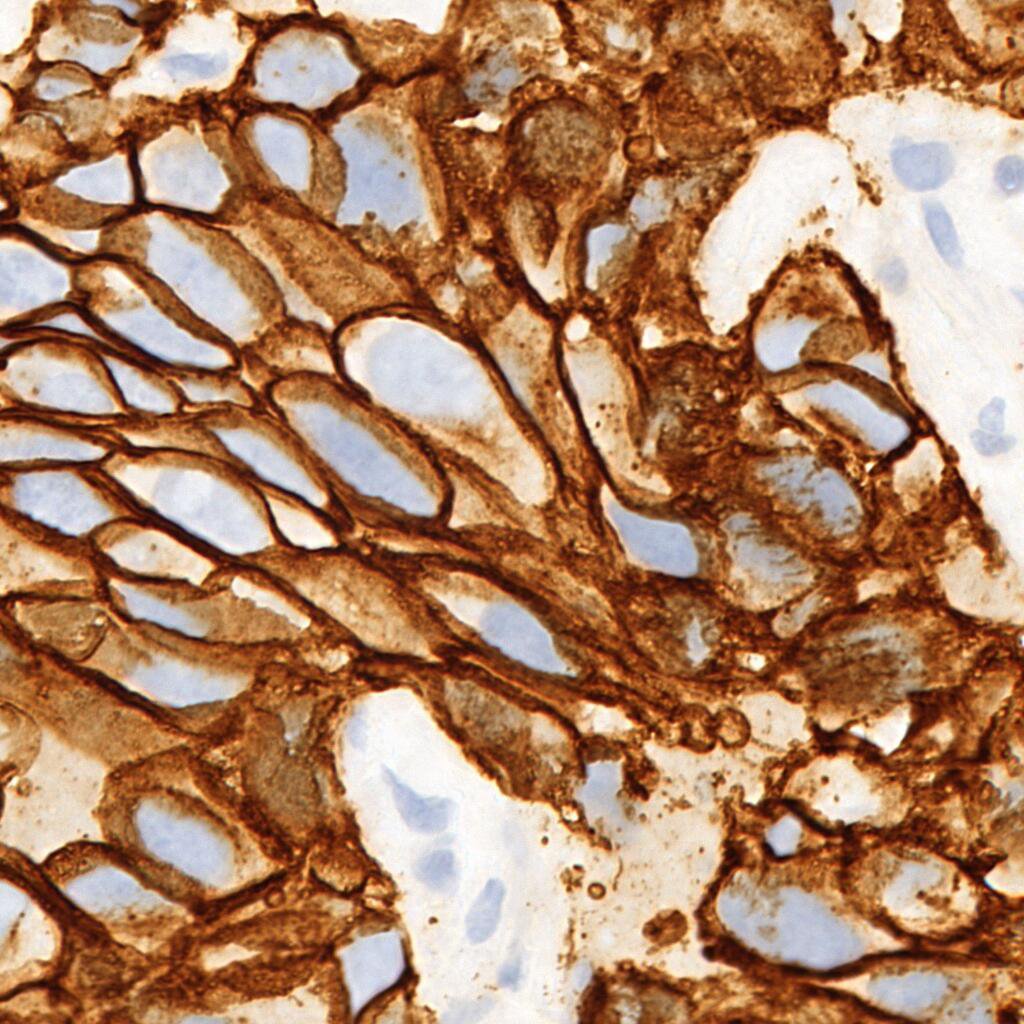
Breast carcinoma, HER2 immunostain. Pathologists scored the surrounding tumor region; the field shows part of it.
HER2 score of the region: 3+
Interpretation: positive